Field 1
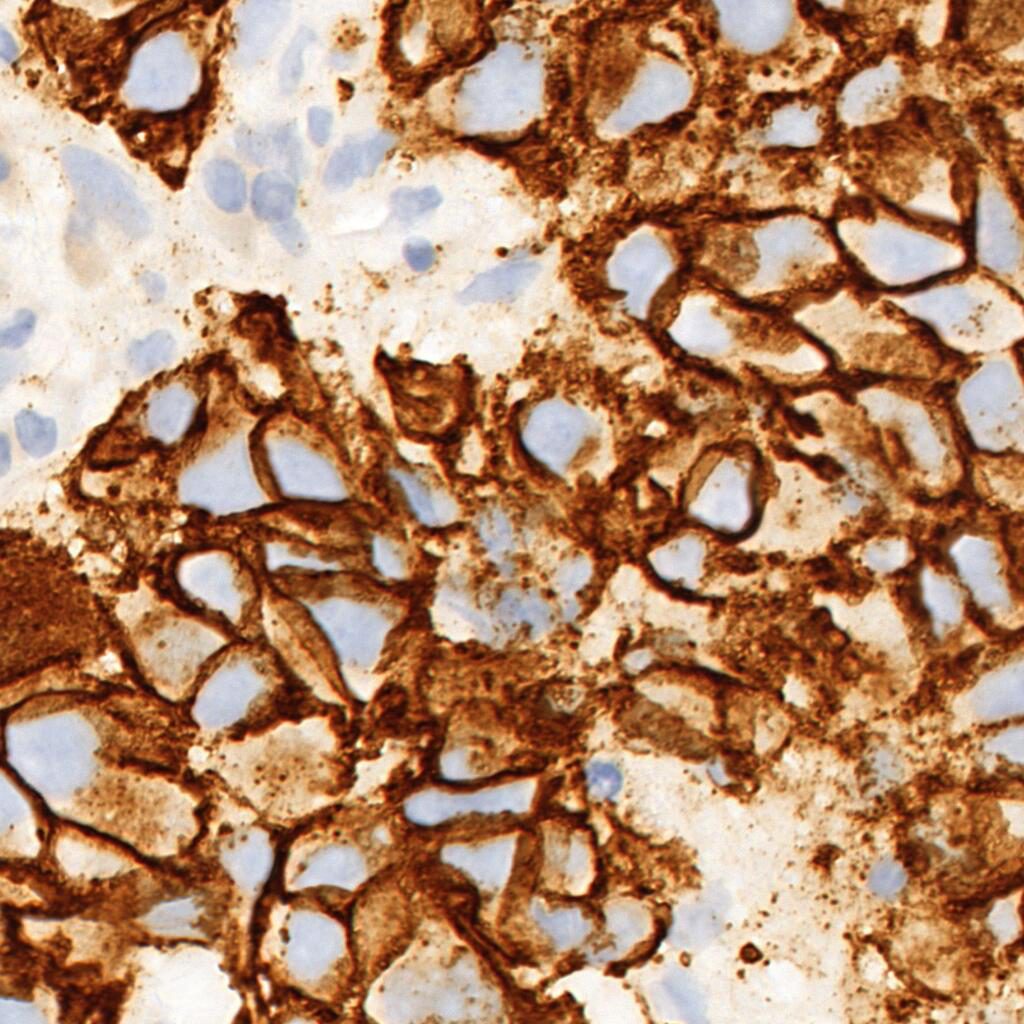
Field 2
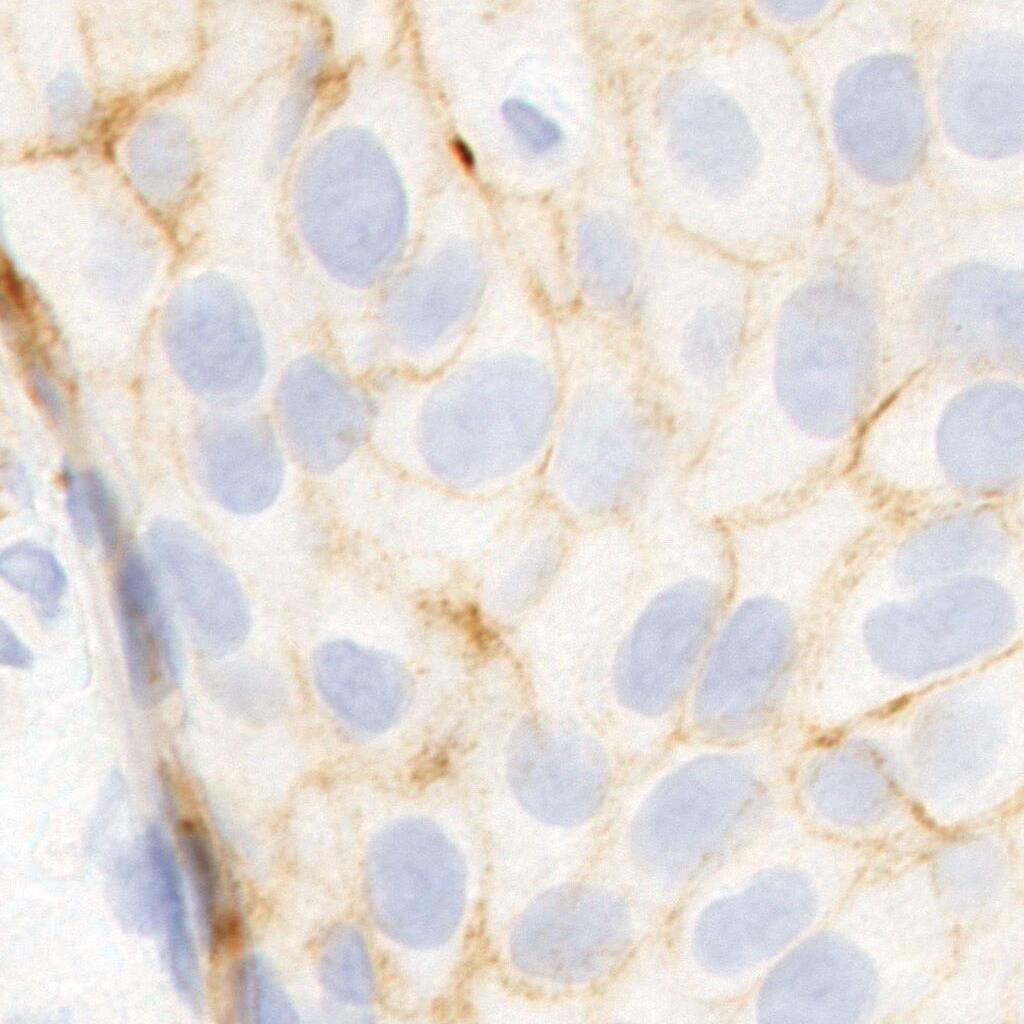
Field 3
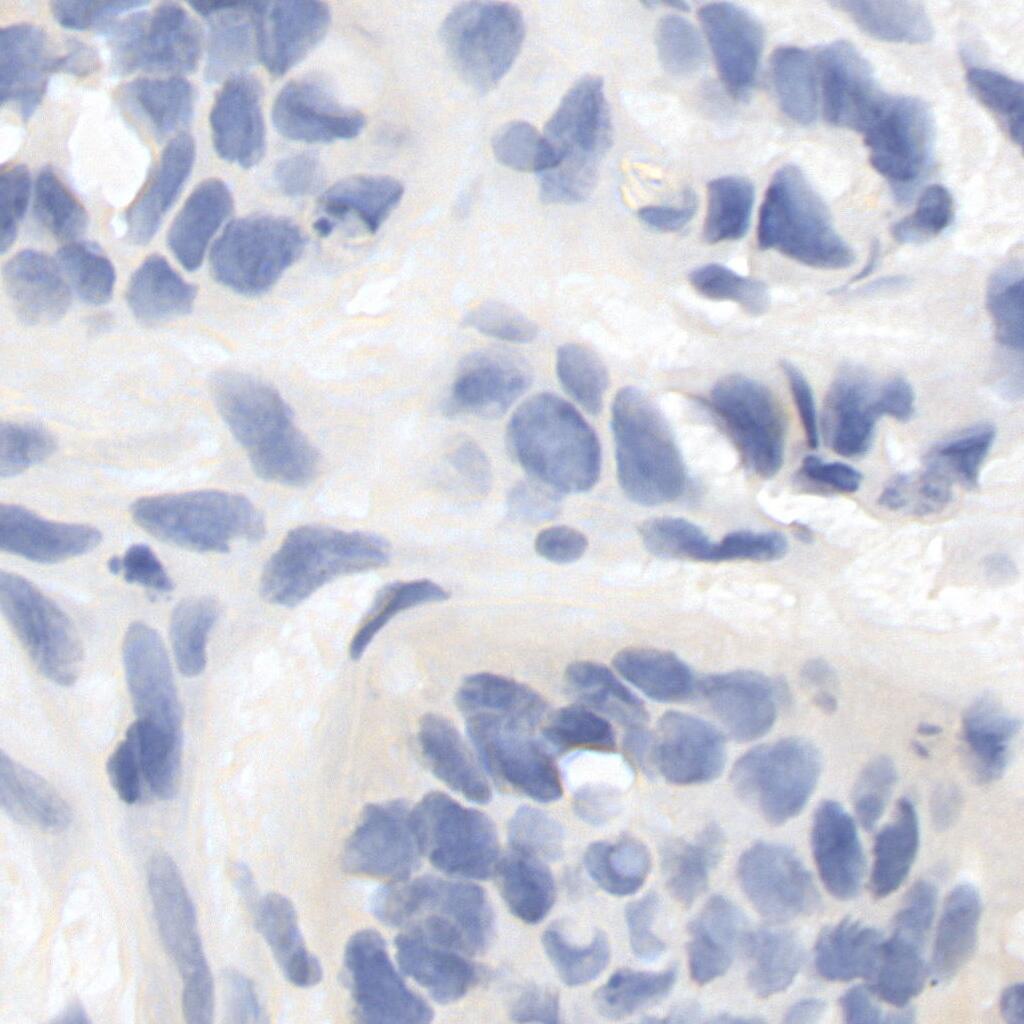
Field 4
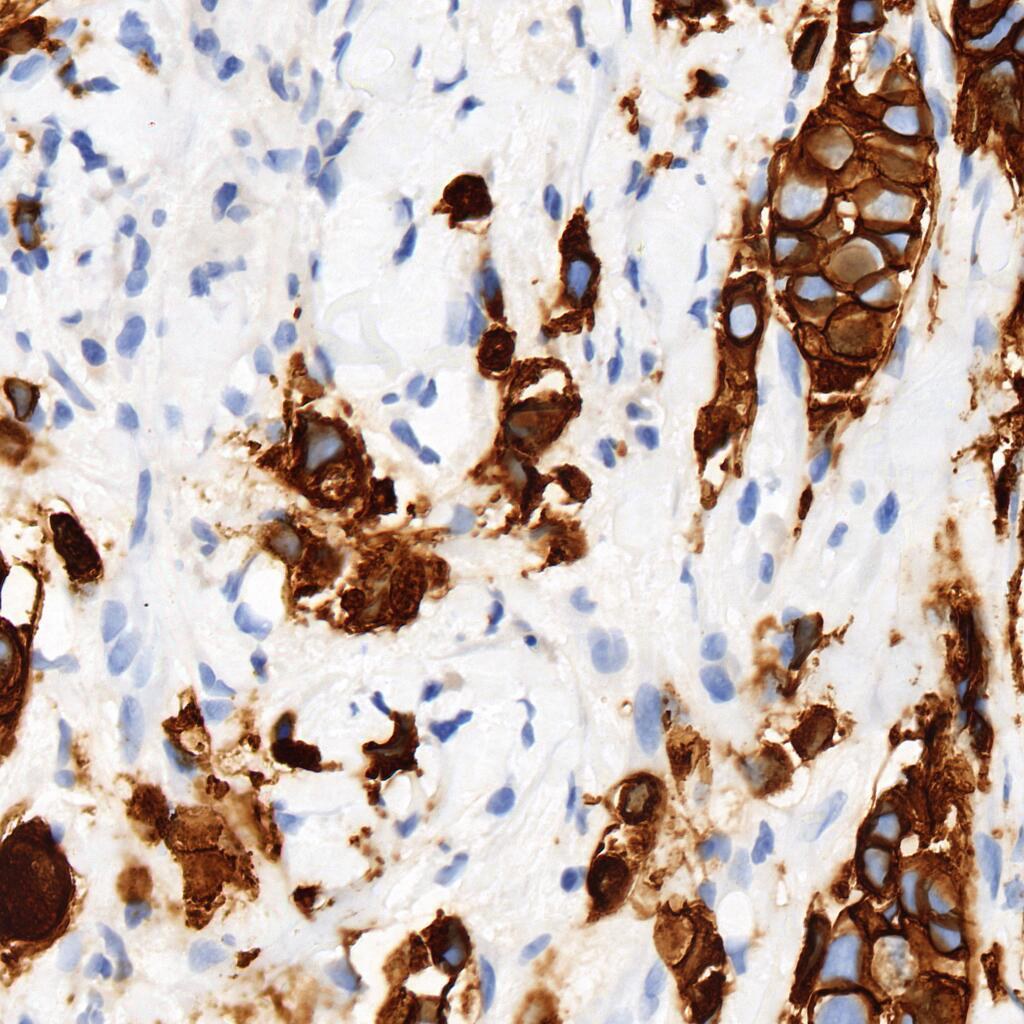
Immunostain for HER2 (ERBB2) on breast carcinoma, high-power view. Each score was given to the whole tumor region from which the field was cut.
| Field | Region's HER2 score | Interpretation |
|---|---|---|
| 1 | 3+ | positive |
| 2 | 1+ | negative |
| 3 | 0 | negative |
| 4 | 3+ | positive |